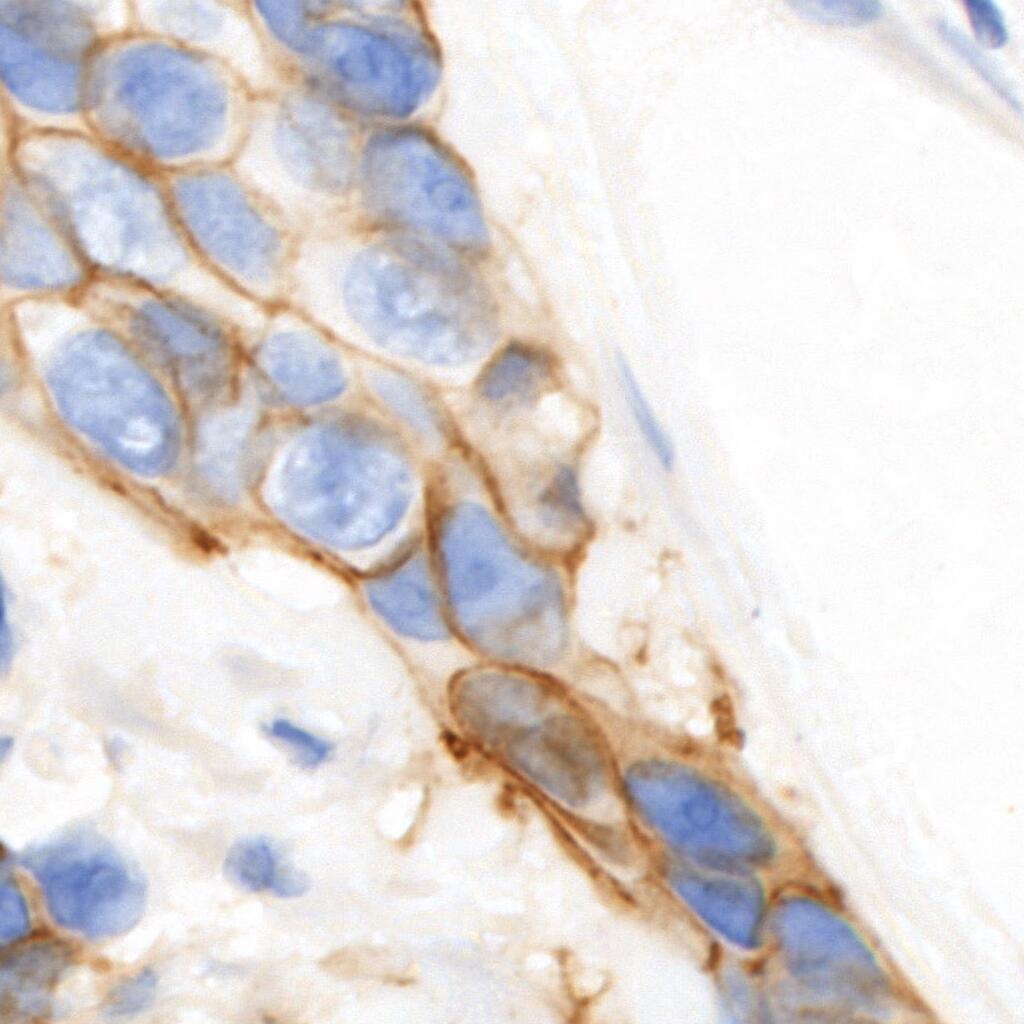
Breast cancer tissue stained for HER2.
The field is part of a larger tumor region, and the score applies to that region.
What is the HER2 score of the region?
HER2 score of the region: 2+, equivocal. This score means weak to moderate complete membrane staining in more than 10% of tumor cells. A patient's HER2 score is read over the whole tumor, not one field.